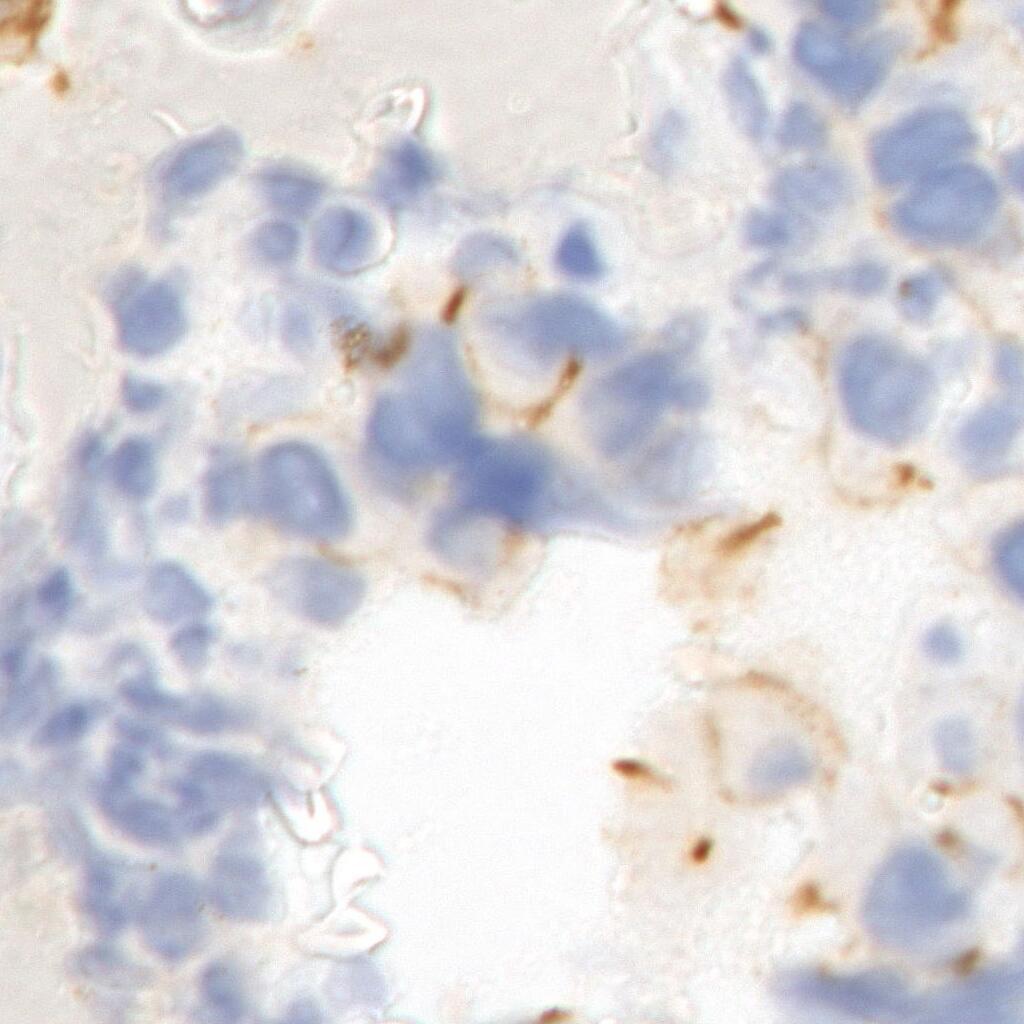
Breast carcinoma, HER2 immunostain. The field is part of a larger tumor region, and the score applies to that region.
The region is negative for HER2 by immunohistochemistry (score 1+).